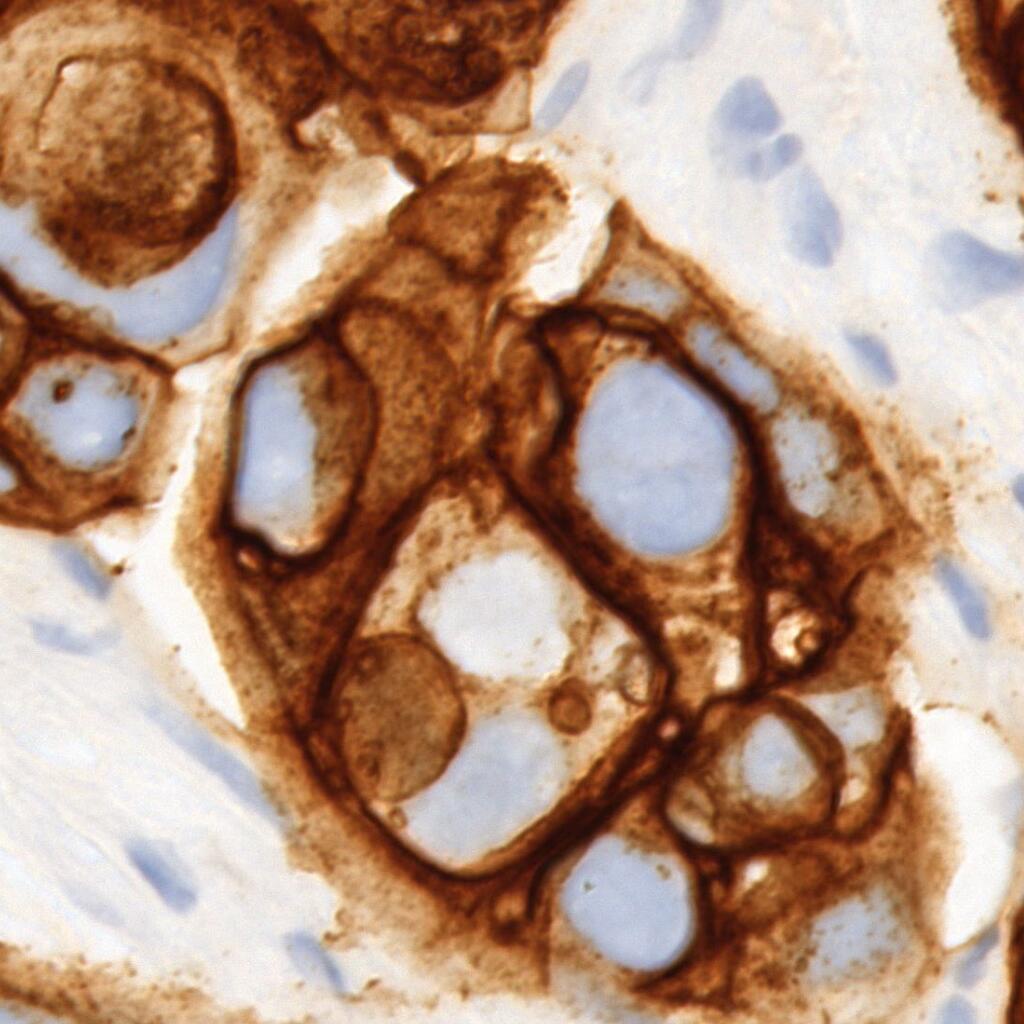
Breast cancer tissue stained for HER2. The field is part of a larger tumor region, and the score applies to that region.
Region's HER2 IHC score: 3+
Interpretation: positive